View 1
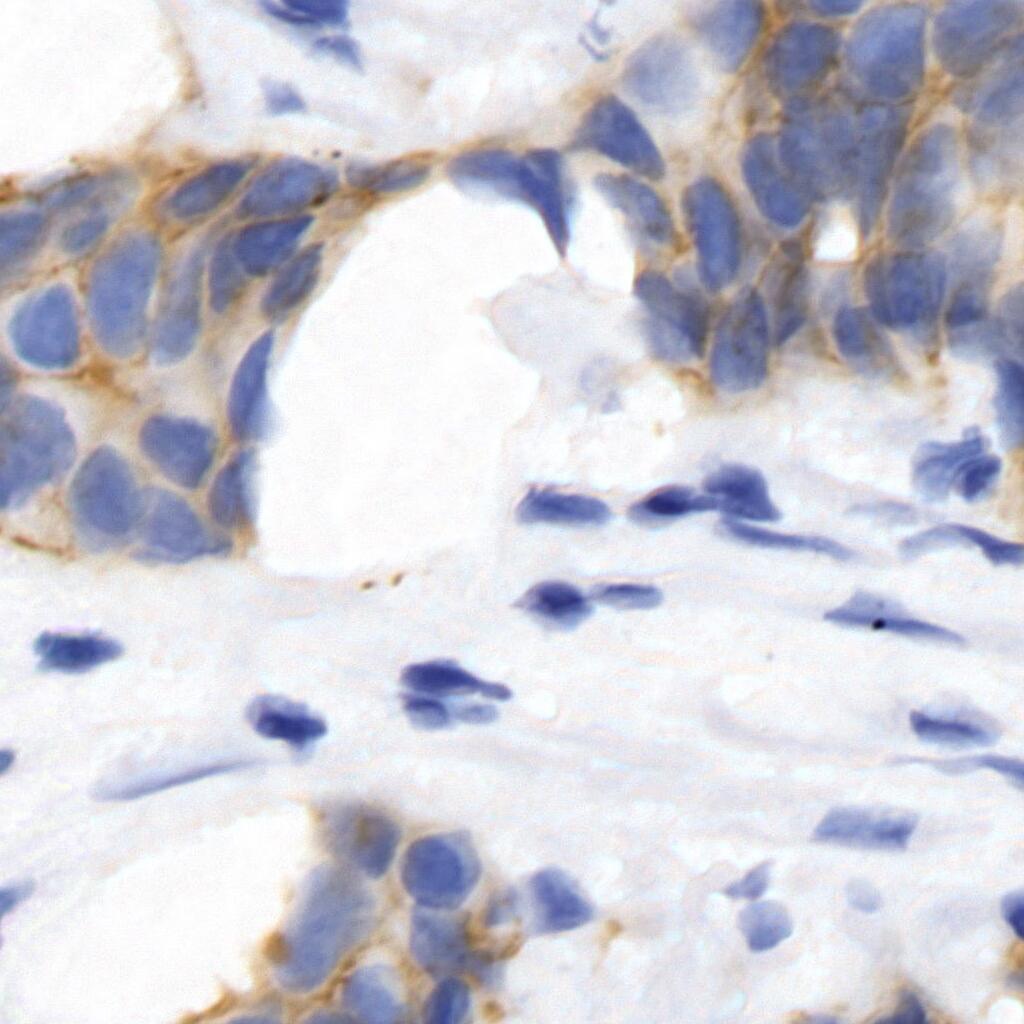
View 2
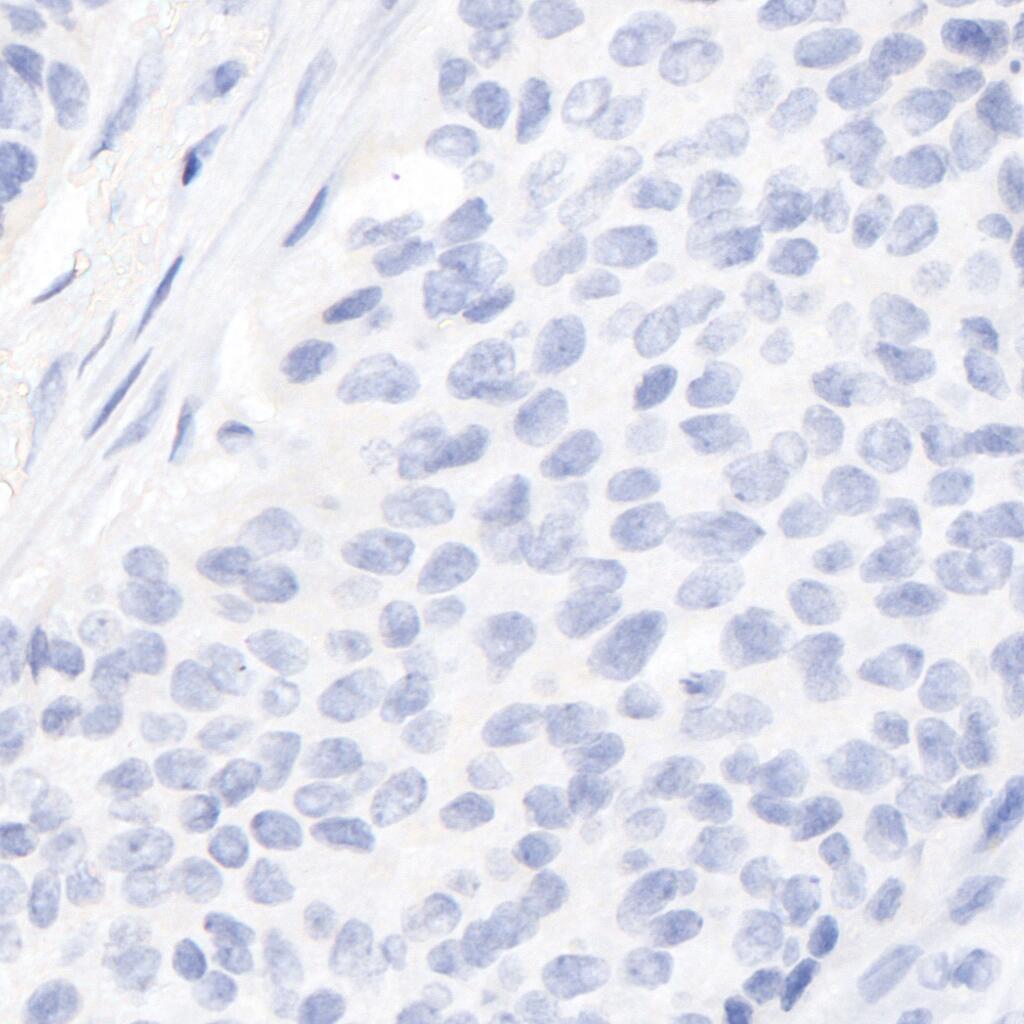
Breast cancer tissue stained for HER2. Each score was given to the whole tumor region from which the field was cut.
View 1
The region scores 1+, a score defined as faint or weak, incomplete membrane staining. The result is negative.
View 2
HER2 score of the region: 0 (negative).